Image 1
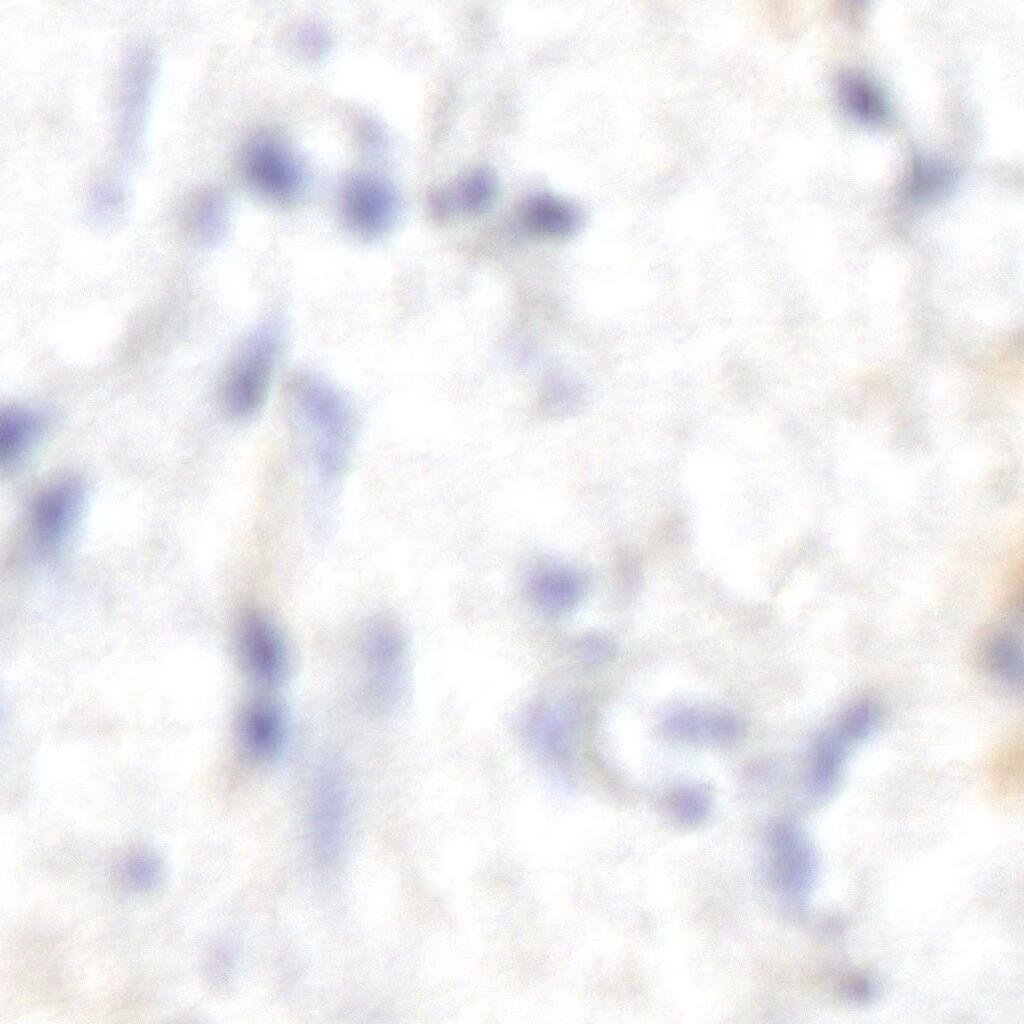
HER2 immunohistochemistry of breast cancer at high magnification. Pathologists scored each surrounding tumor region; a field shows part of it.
HER2 score of the region: 0 (negative). A patient's HER2 score is read over the whole tumor, not one field.
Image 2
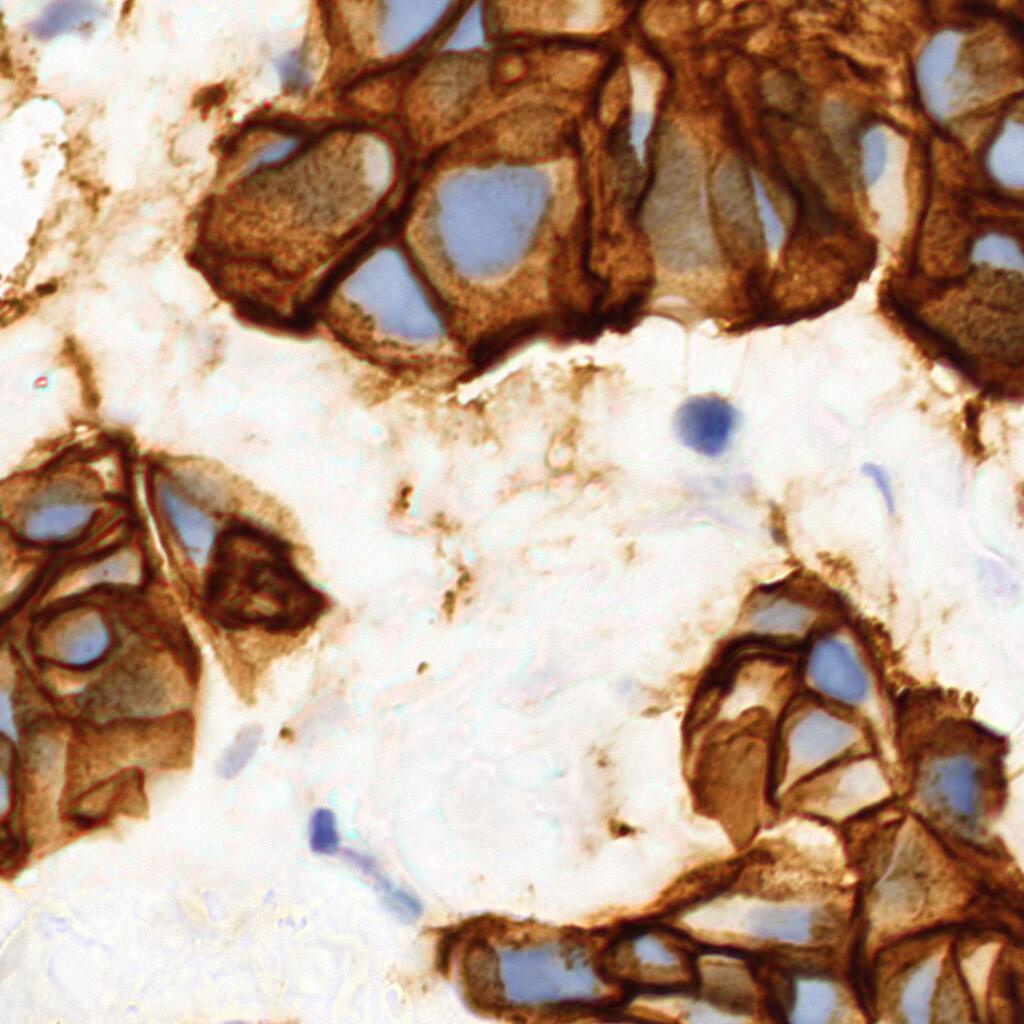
Region's HER2 IHC score: 3+ (positive).
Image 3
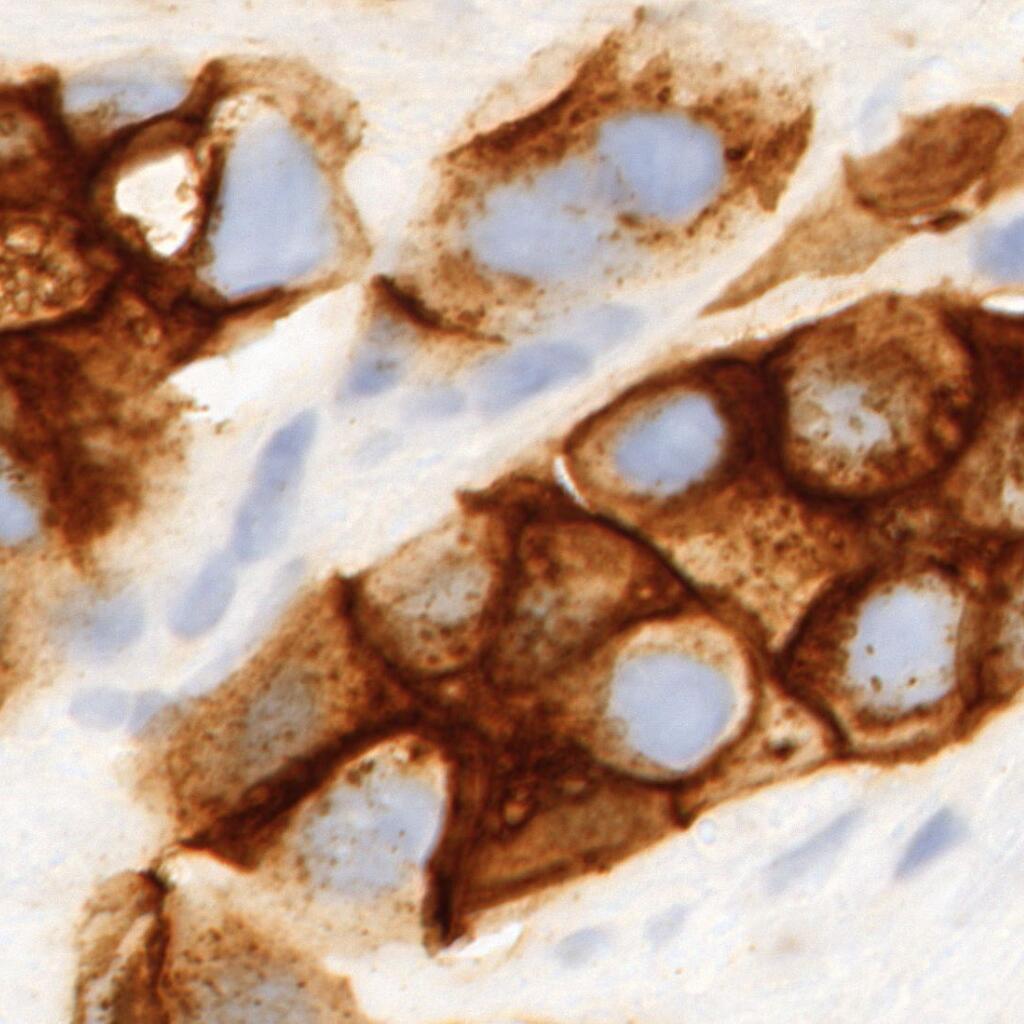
The region is positive for HER2 by immunohistochemistry (score 3+).